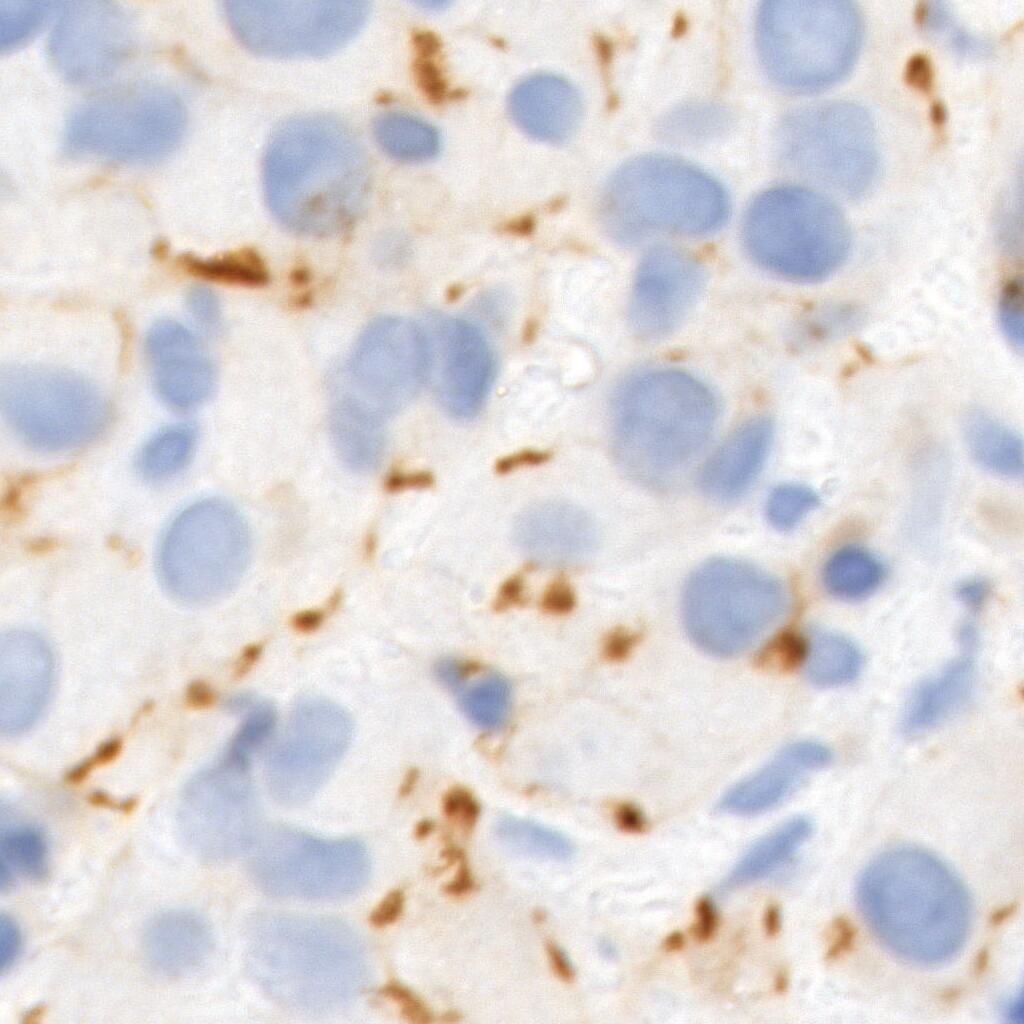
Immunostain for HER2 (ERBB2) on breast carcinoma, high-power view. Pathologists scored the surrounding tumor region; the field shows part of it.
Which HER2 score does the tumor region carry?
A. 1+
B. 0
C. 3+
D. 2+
A. 1+